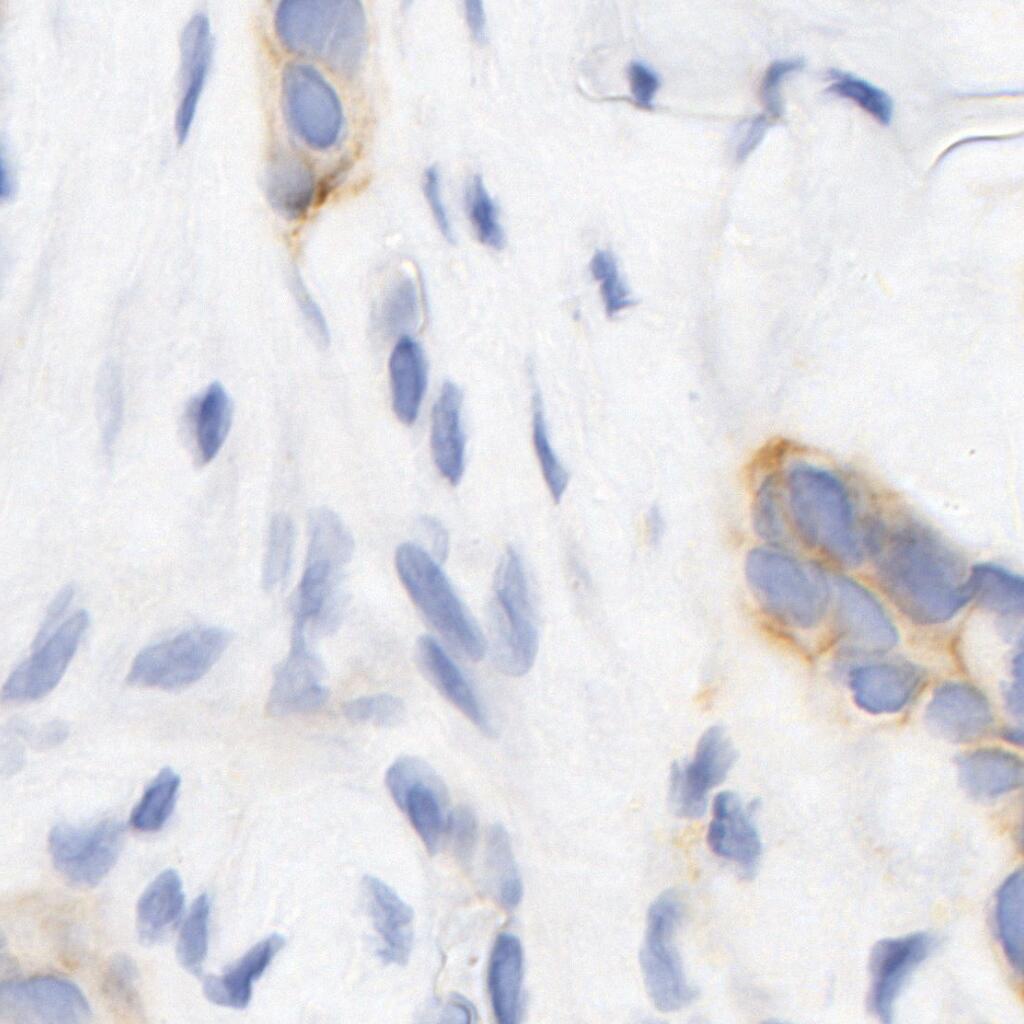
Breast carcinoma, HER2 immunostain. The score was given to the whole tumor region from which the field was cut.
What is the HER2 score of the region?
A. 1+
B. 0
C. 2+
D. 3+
A. 1+